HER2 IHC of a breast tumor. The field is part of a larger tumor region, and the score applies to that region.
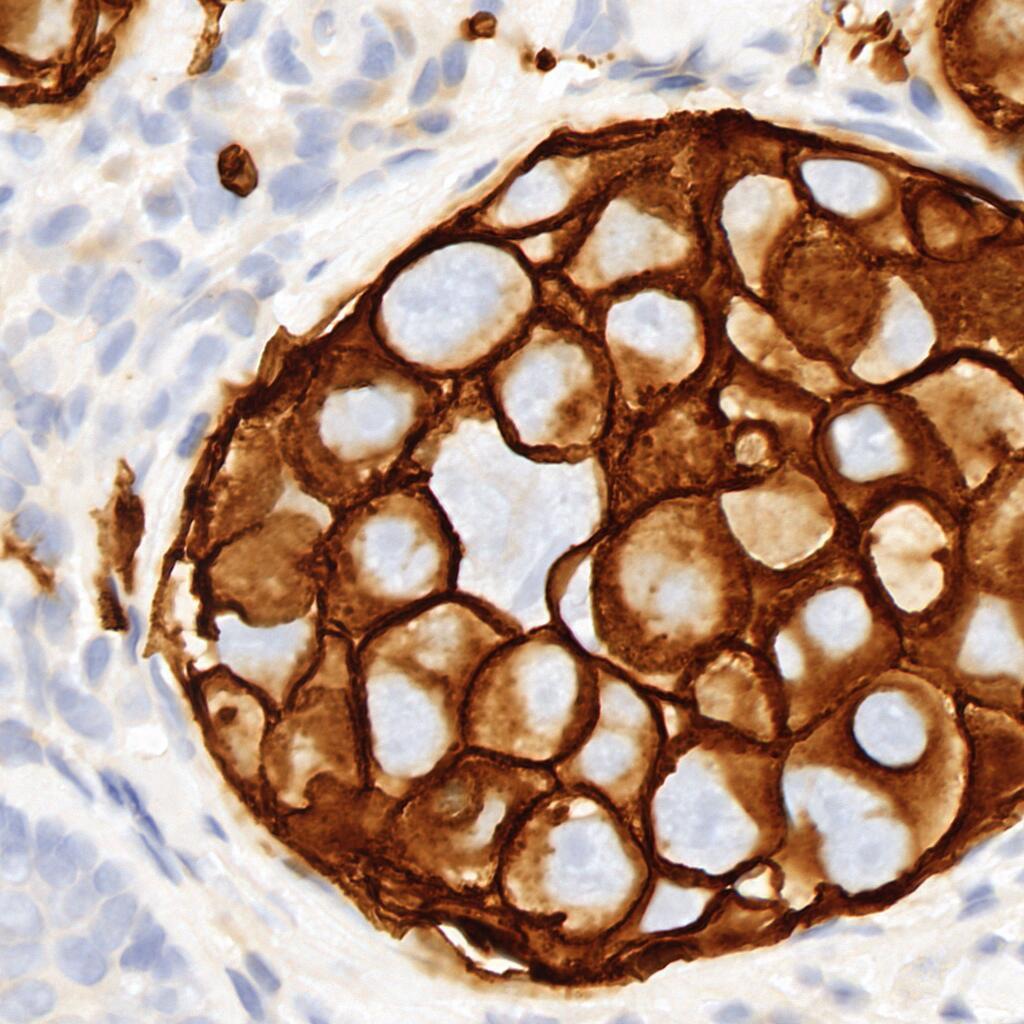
IHC score of the tumor region: 3+
Interpretation: positive